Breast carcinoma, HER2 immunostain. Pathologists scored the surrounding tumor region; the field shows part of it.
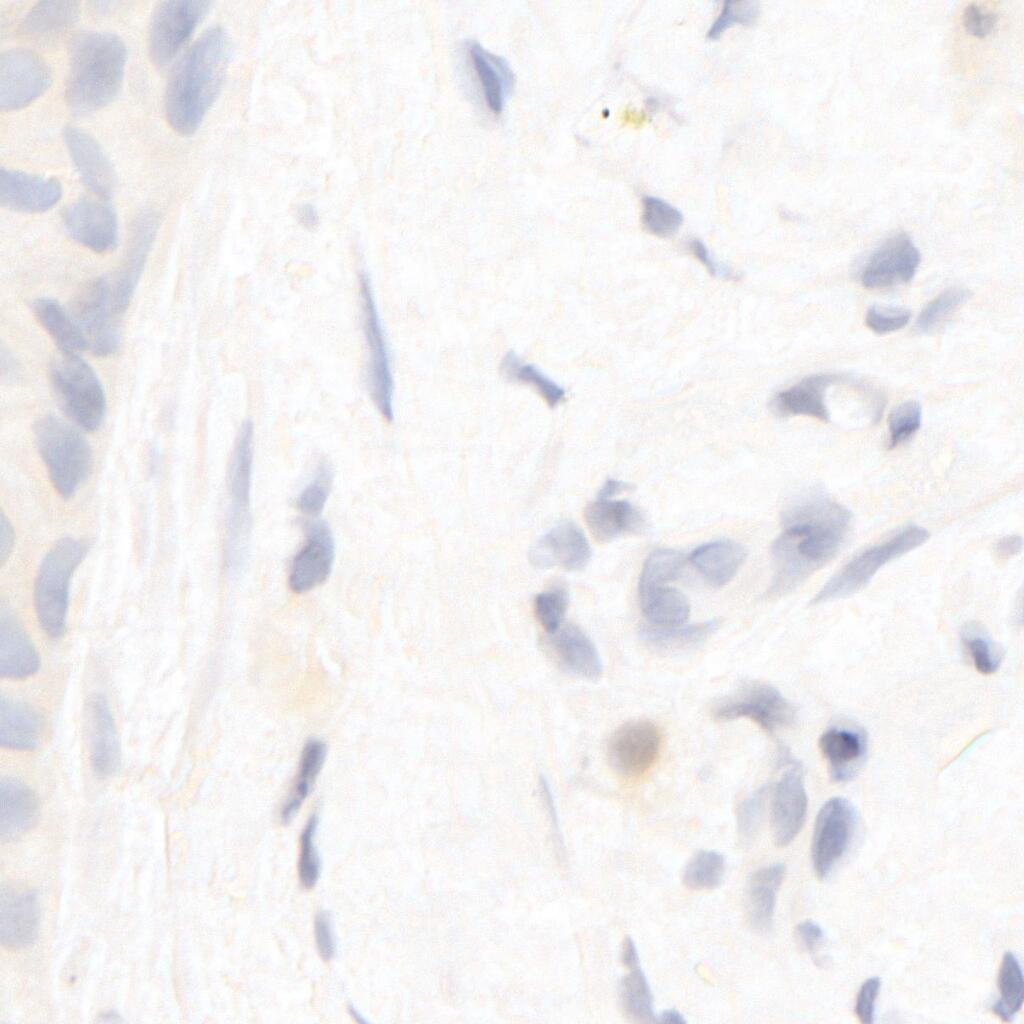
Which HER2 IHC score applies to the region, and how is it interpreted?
HER2 score of the region: 0, negative. A patient's HER2 score is read over the whole tumor, not one field.